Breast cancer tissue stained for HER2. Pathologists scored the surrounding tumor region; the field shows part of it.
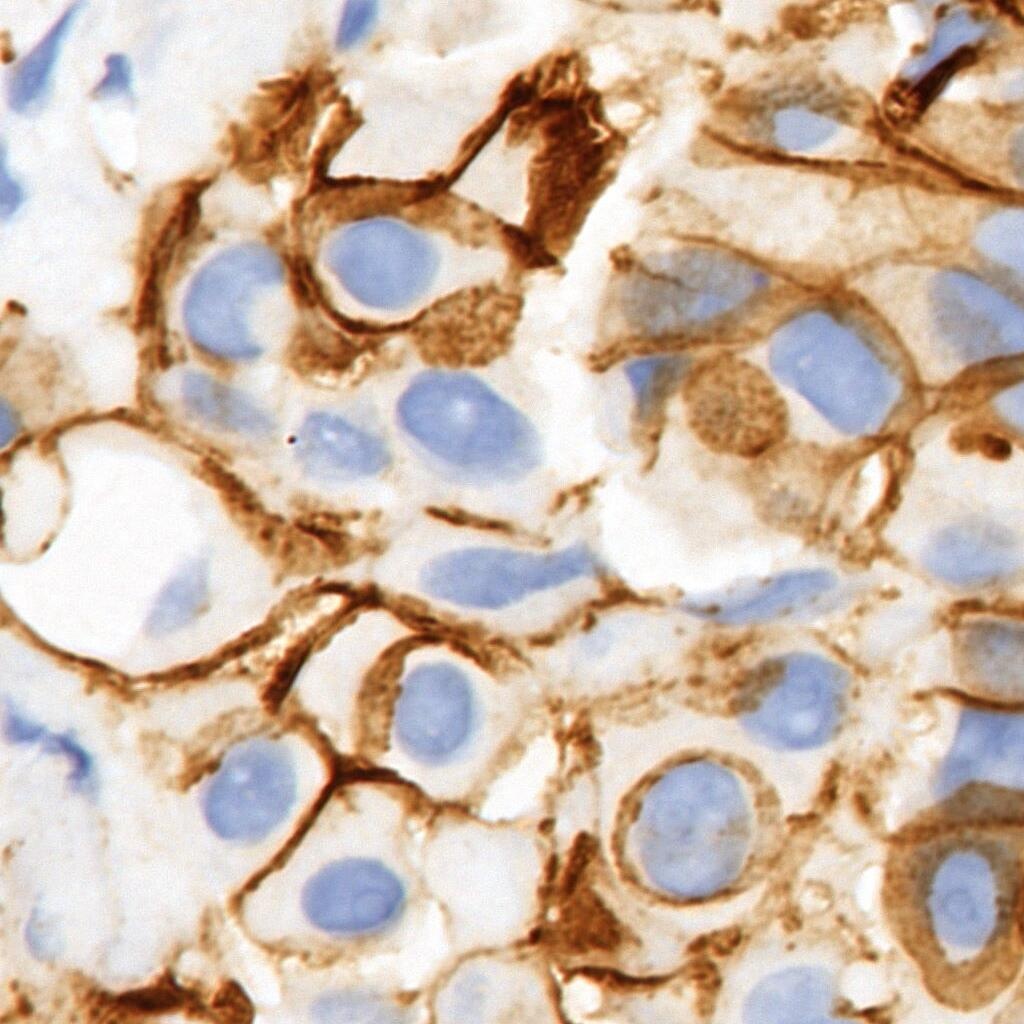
HER2 score of the region: 2+
Interpretation: equivocal